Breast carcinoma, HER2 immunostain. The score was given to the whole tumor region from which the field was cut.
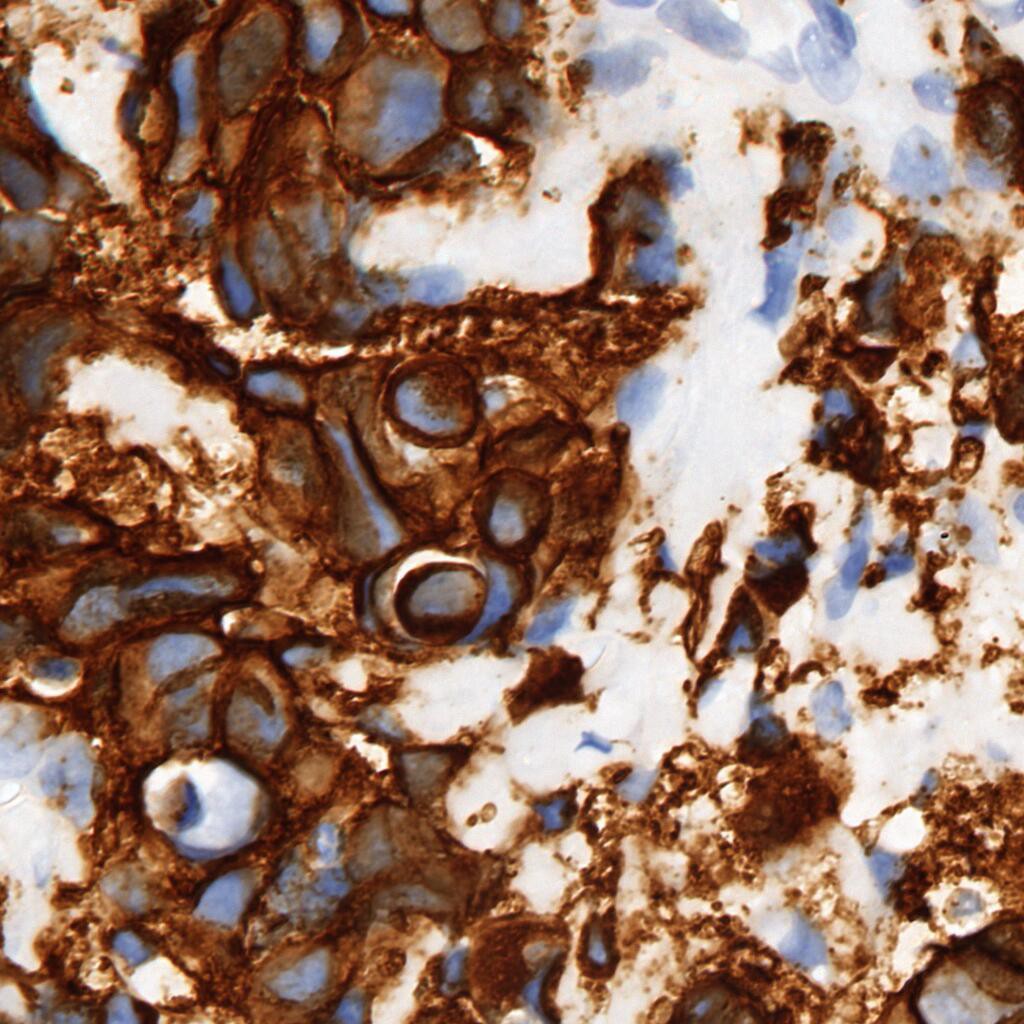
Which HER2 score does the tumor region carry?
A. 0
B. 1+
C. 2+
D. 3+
D. 3+